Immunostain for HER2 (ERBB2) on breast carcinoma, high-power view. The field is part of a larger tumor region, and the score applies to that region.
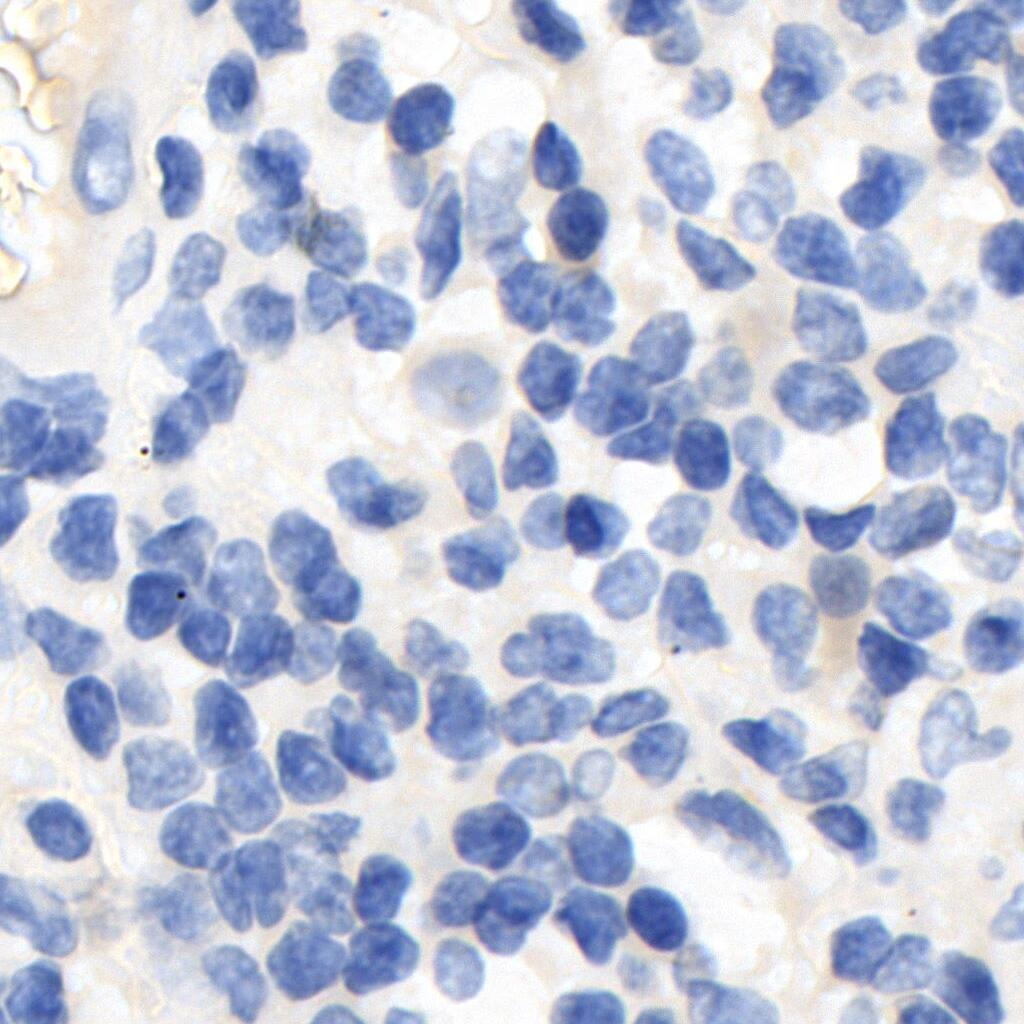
The region scores 0, which is negative. A patient's HER2 score is read over the whole tumor, not one field.